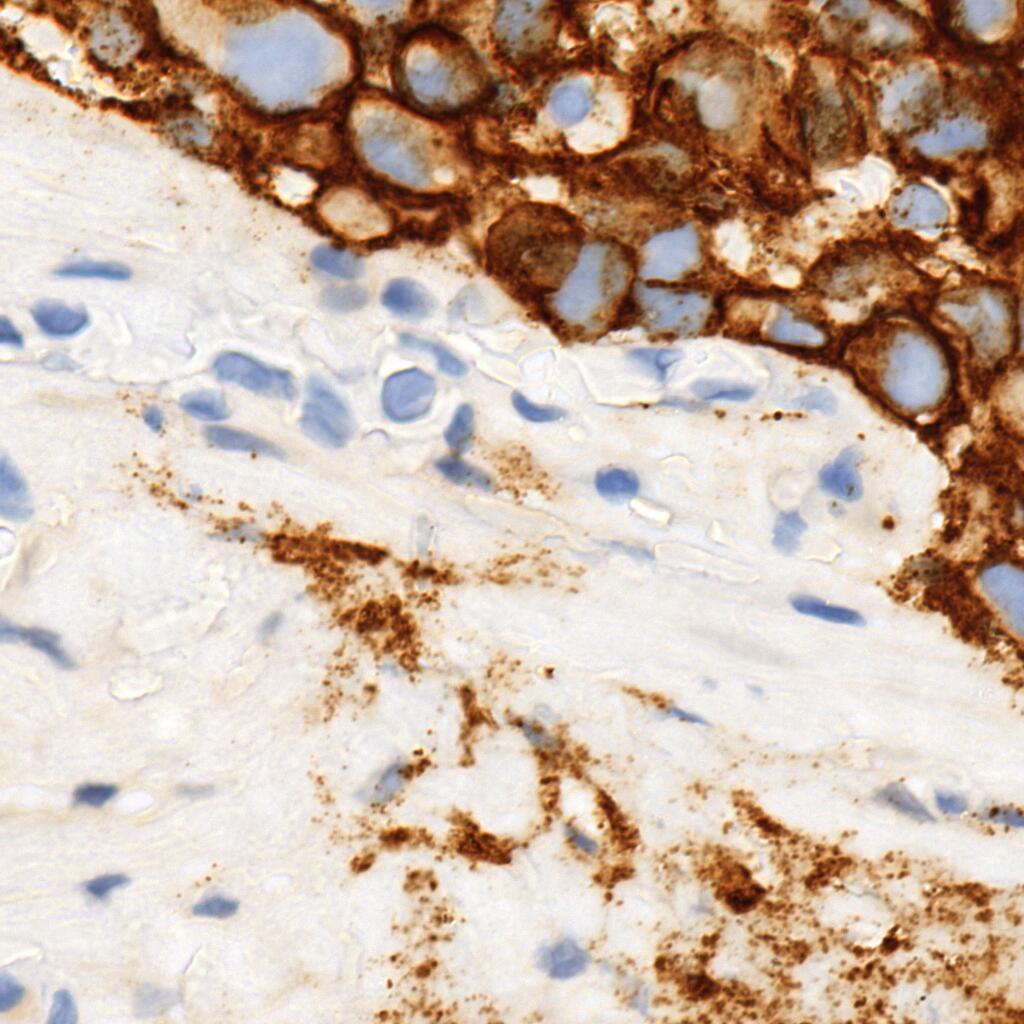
Breast carcinoma, HER2 immunostain.
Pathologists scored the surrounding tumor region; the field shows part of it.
The region is positive for HER2 by immunohistochemistry (score 3+). A patient's HER2 score is read over the whole tumor, not one field.